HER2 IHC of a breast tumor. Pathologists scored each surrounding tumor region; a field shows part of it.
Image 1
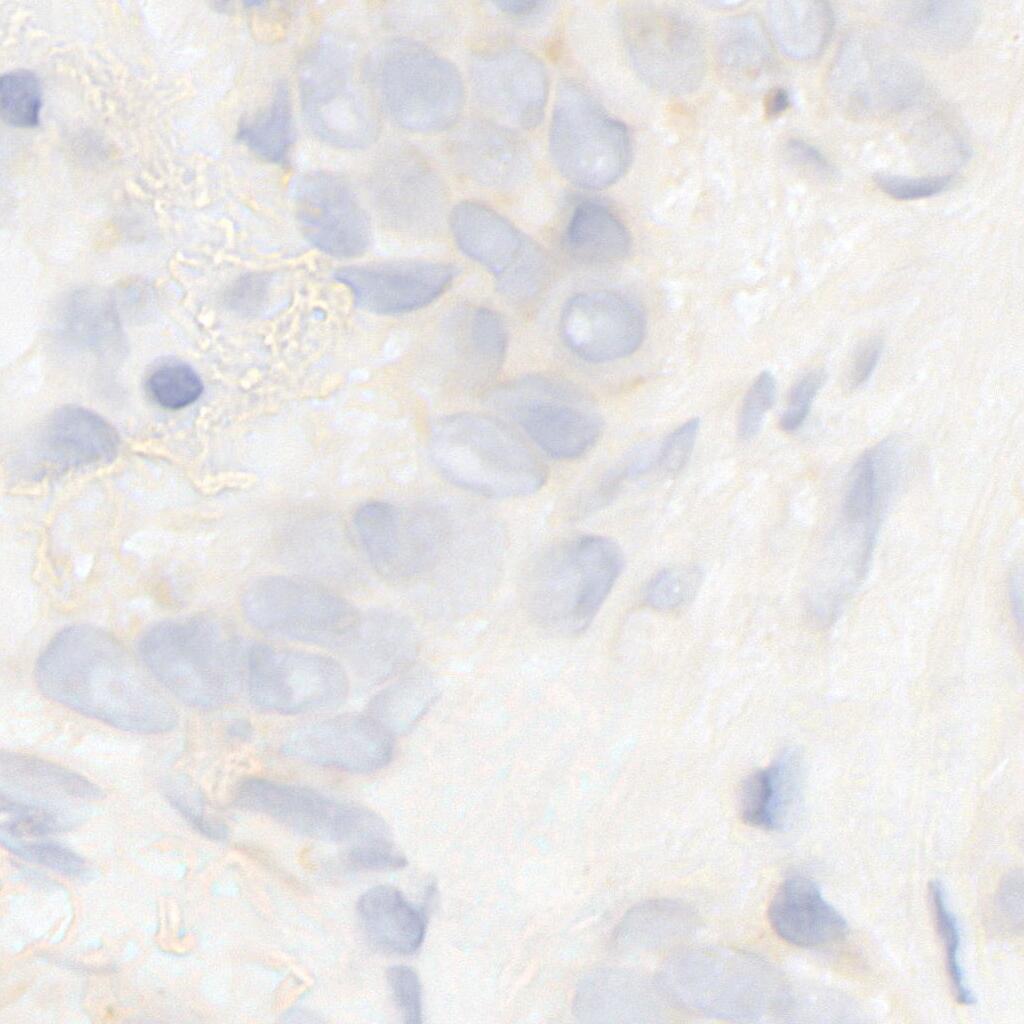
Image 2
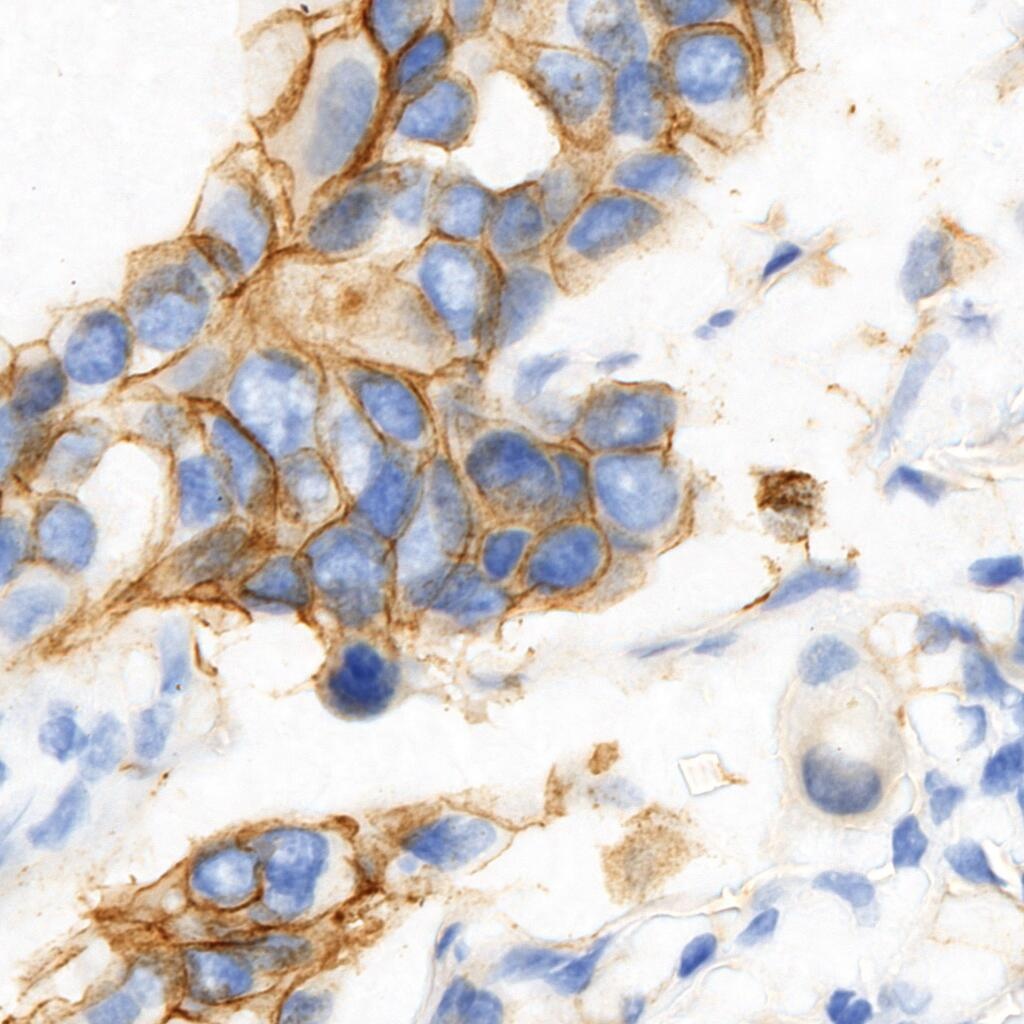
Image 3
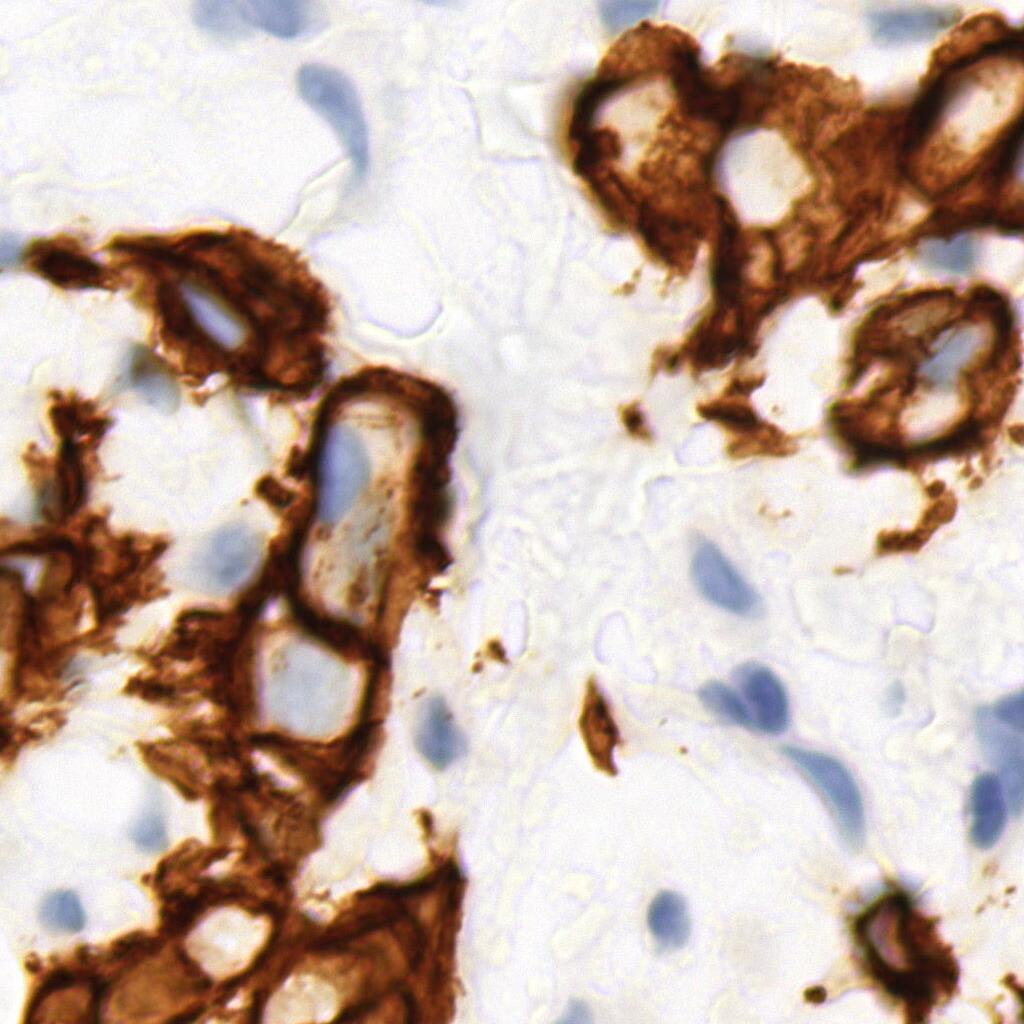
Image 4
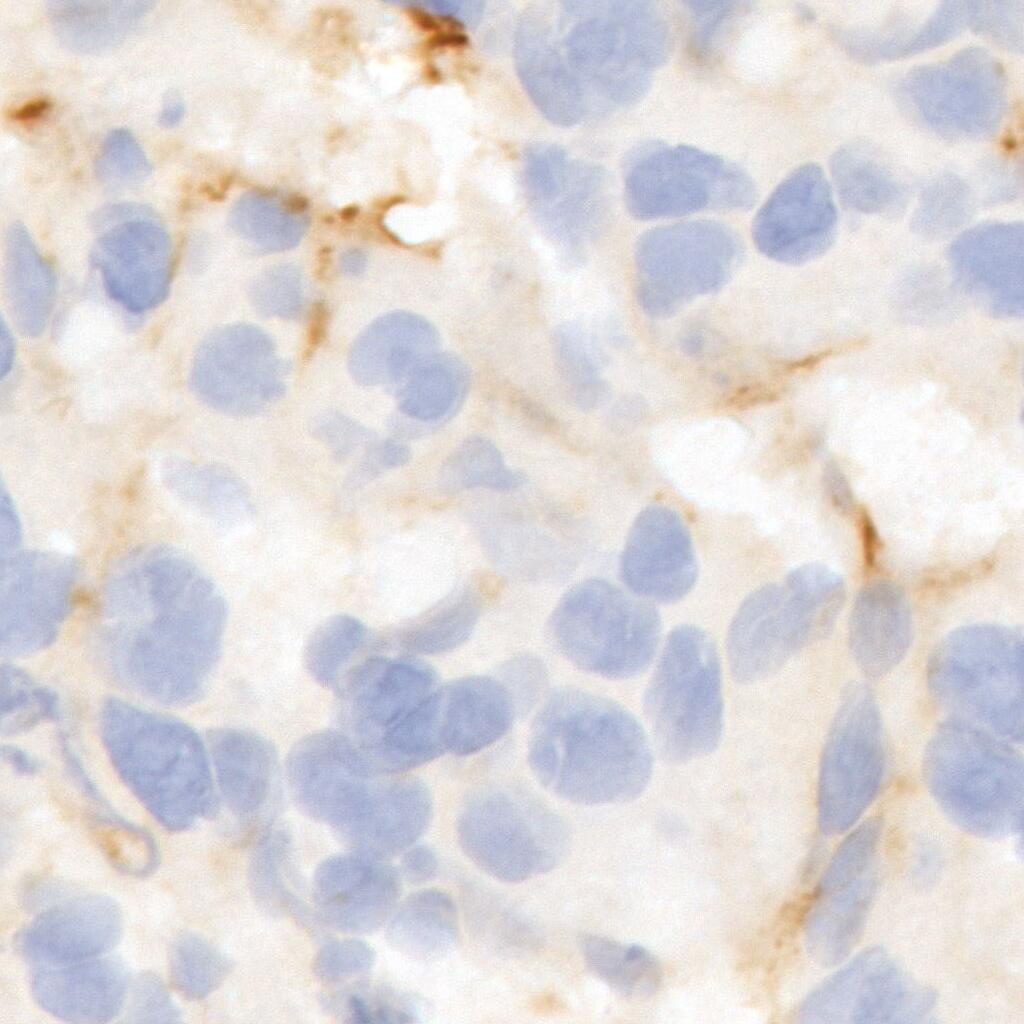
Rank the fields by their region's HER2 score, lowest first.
Image 1 (0), Image 4 (1+), Image 2 (2+), Image 3 (3+).
Image 1: negative.
Image 2: equivocal.
Image 3: positive.
Image 4: negative.